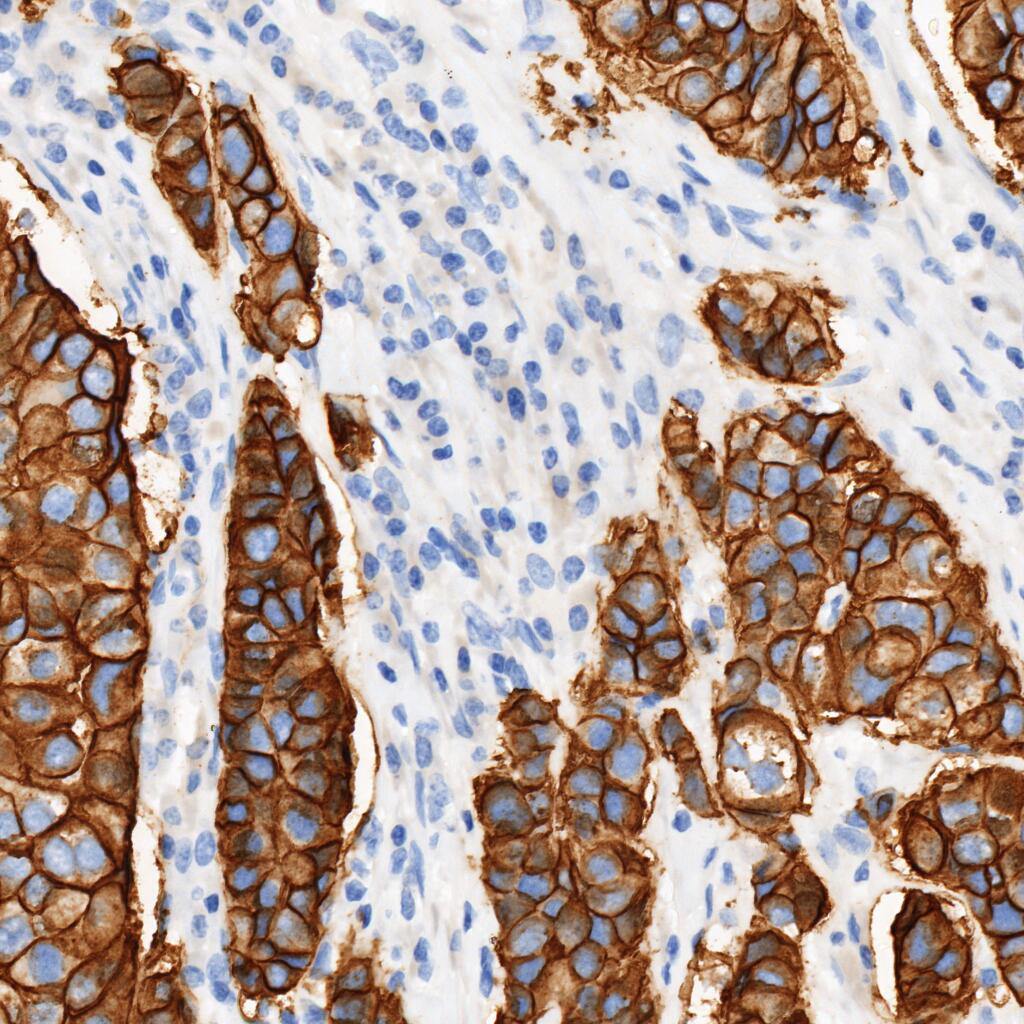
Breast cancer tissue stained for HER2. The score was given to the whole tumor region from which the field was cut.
Region's HER2 IHC score: 3+, positive. This score means intense, complete circumferential membrane staining in over 10% of tumor cells.